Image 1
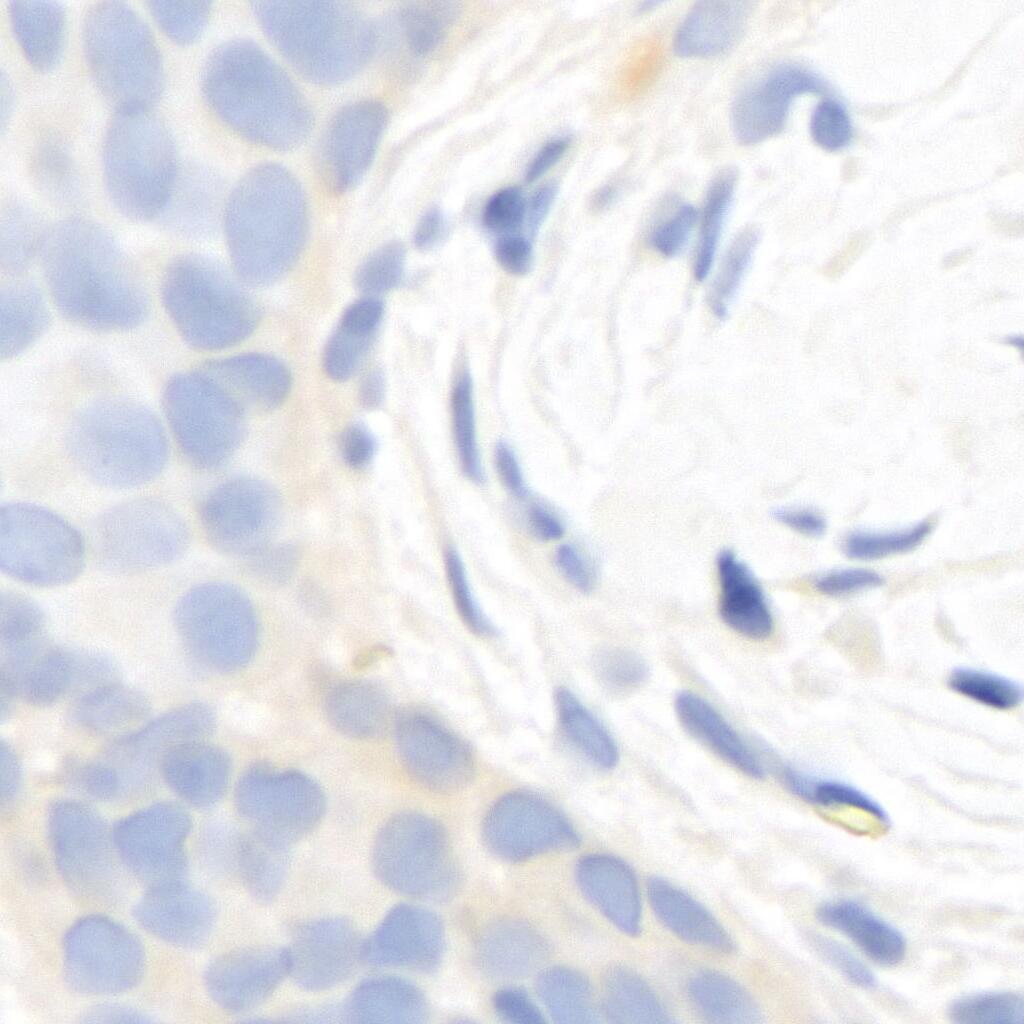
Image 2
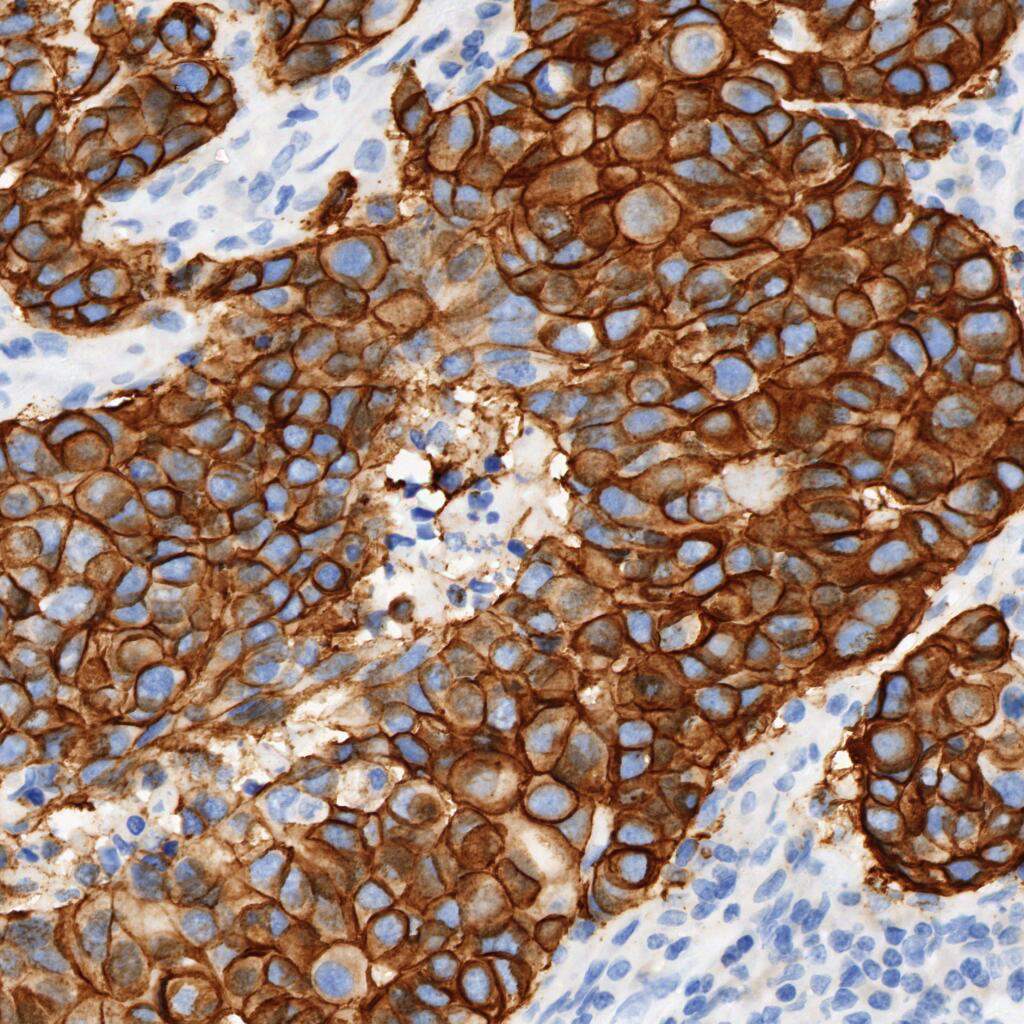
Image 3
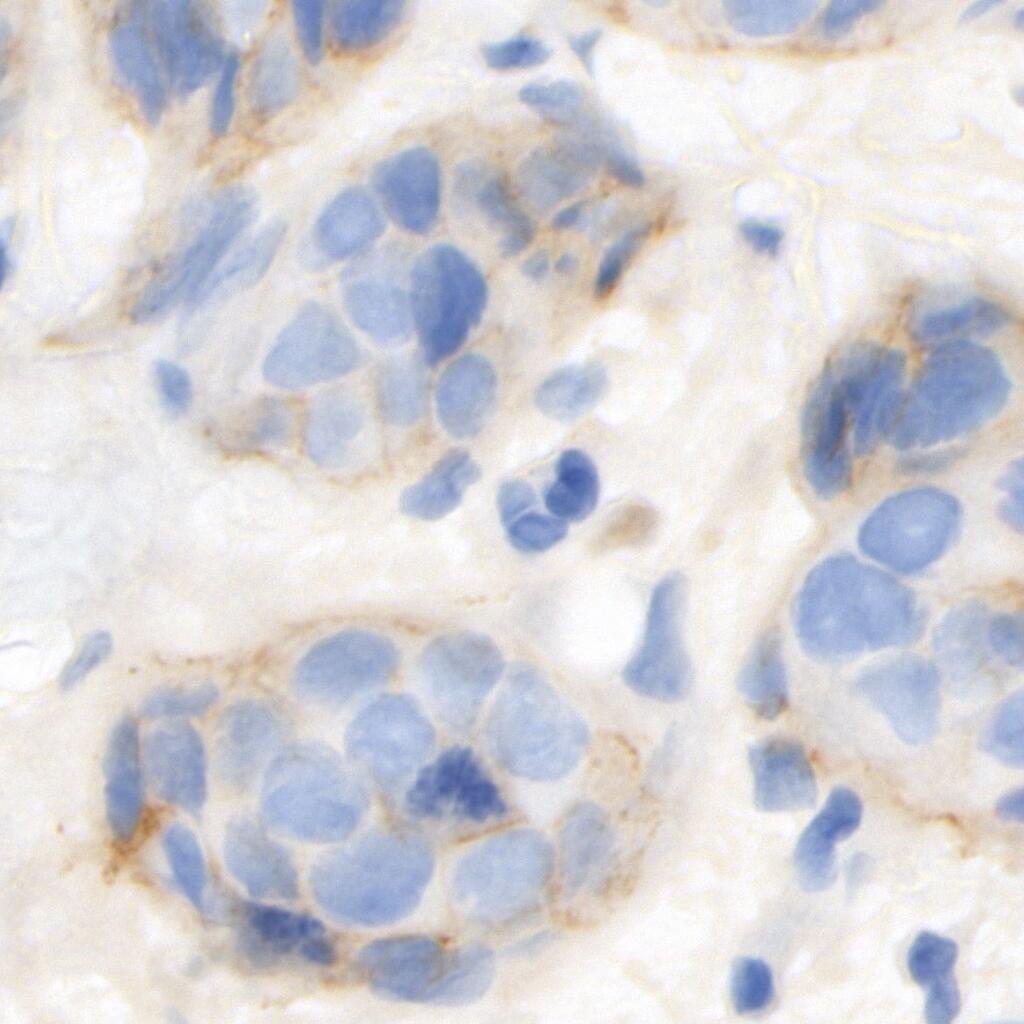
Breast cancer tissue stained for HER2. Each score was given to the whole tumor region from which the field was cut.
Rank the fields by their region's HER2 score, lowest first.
Image 1 (0), Image 3 (1+), Image 2 (3+).
Image 1: negative.
Image 2: positive.
Image 3: negative.